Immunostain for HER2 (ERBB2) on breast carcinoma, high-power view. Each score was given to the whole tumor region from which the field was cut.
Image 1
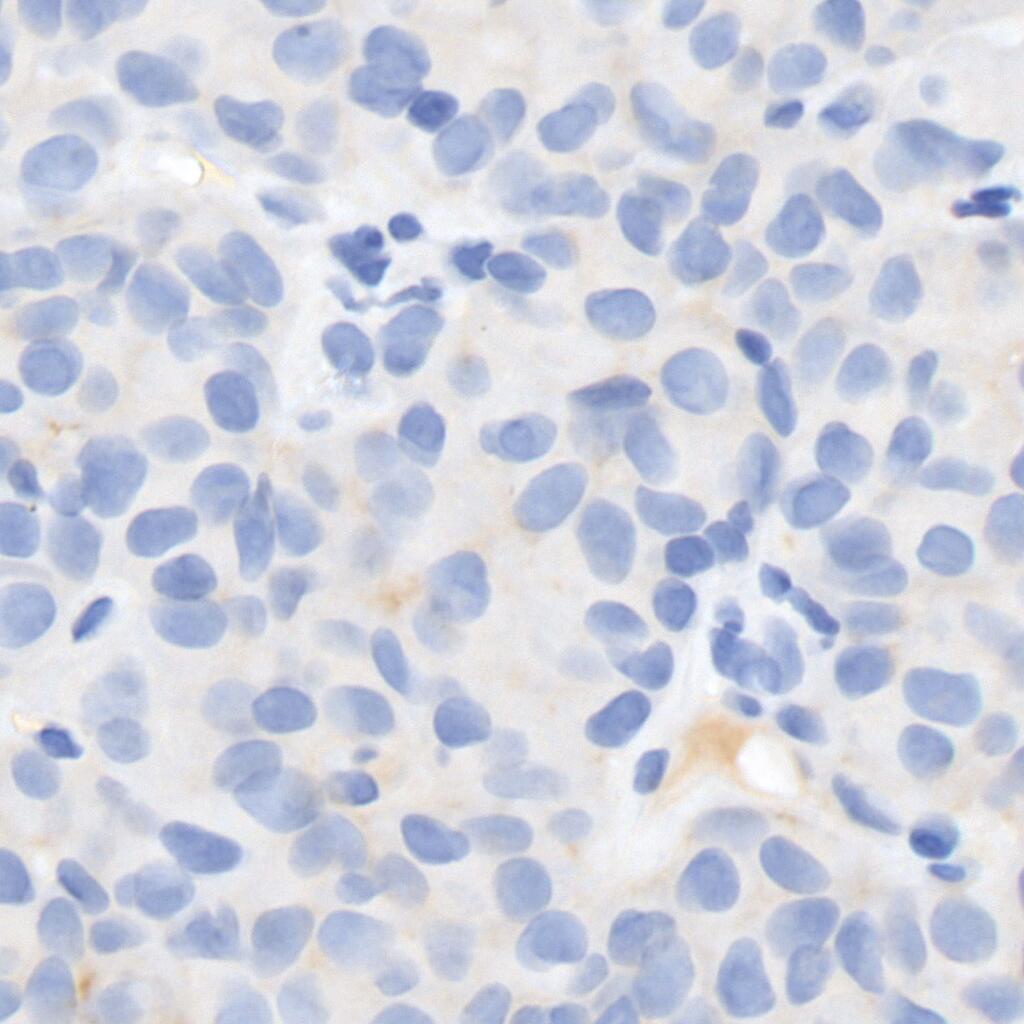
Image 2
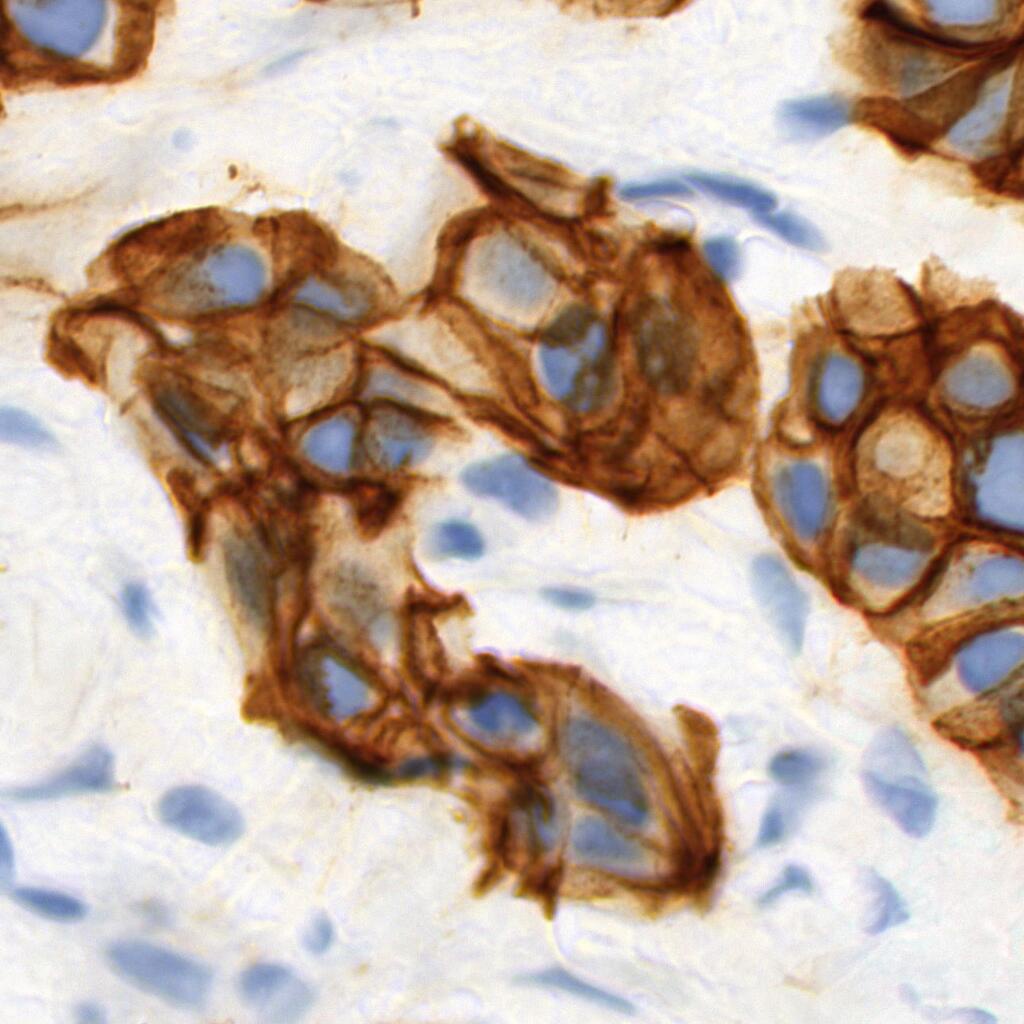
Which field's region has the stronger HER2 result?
The region of Image 2 (3+) scores higher than the region of Image 1 (0).
Image 1: negative.
Image 2: positive.